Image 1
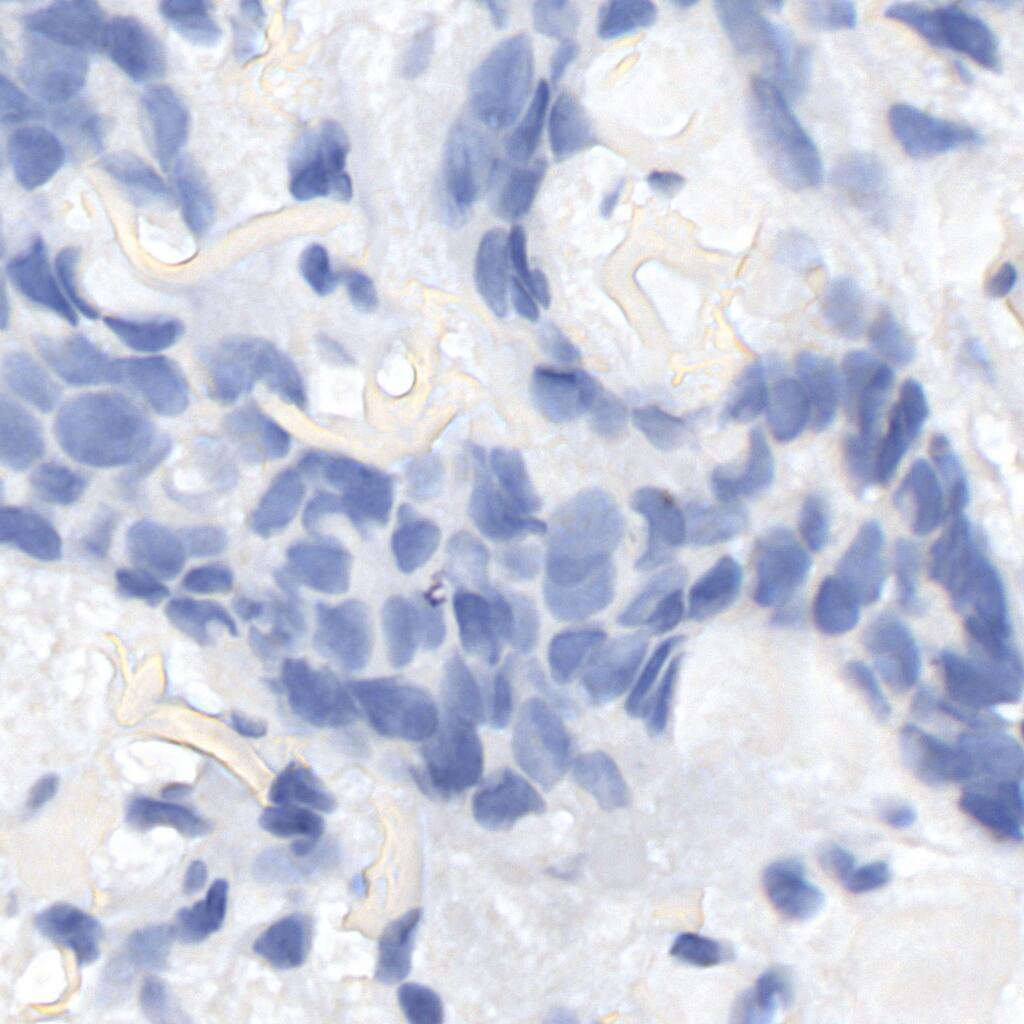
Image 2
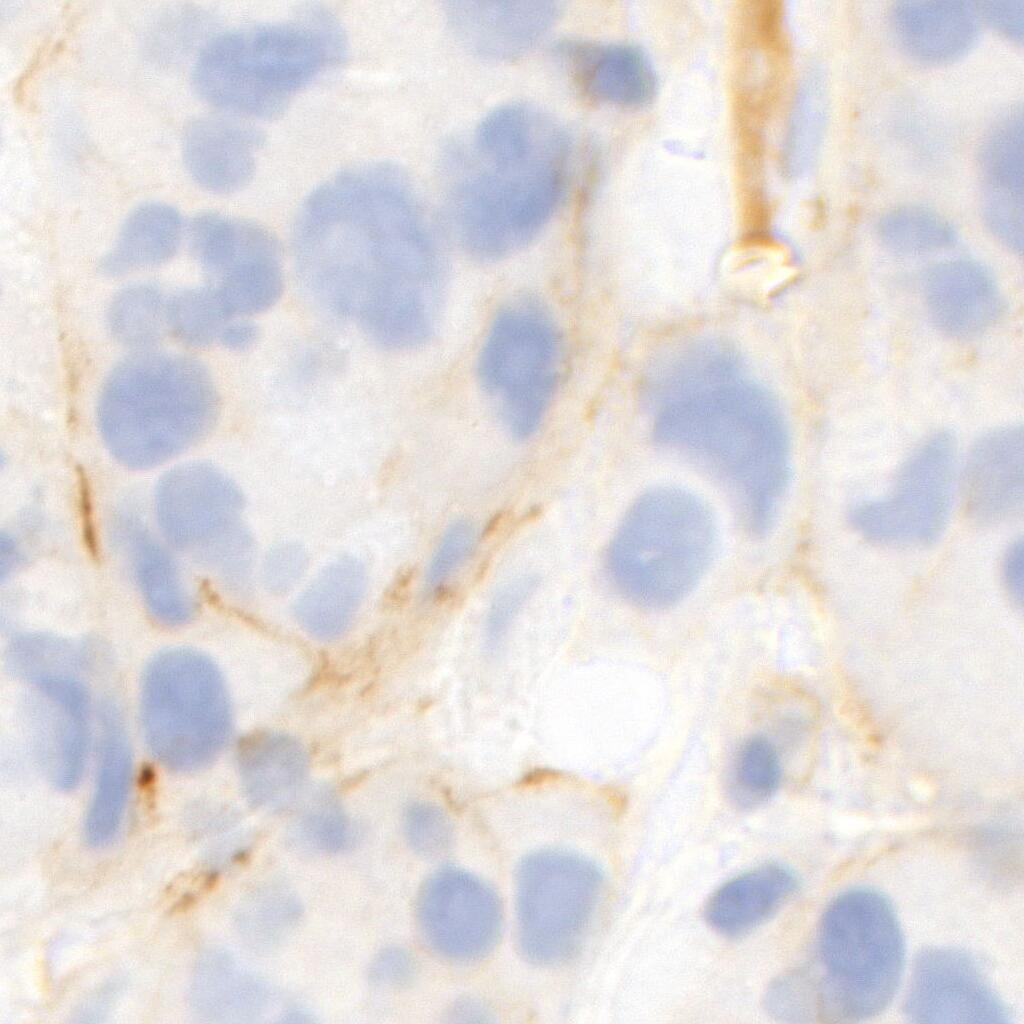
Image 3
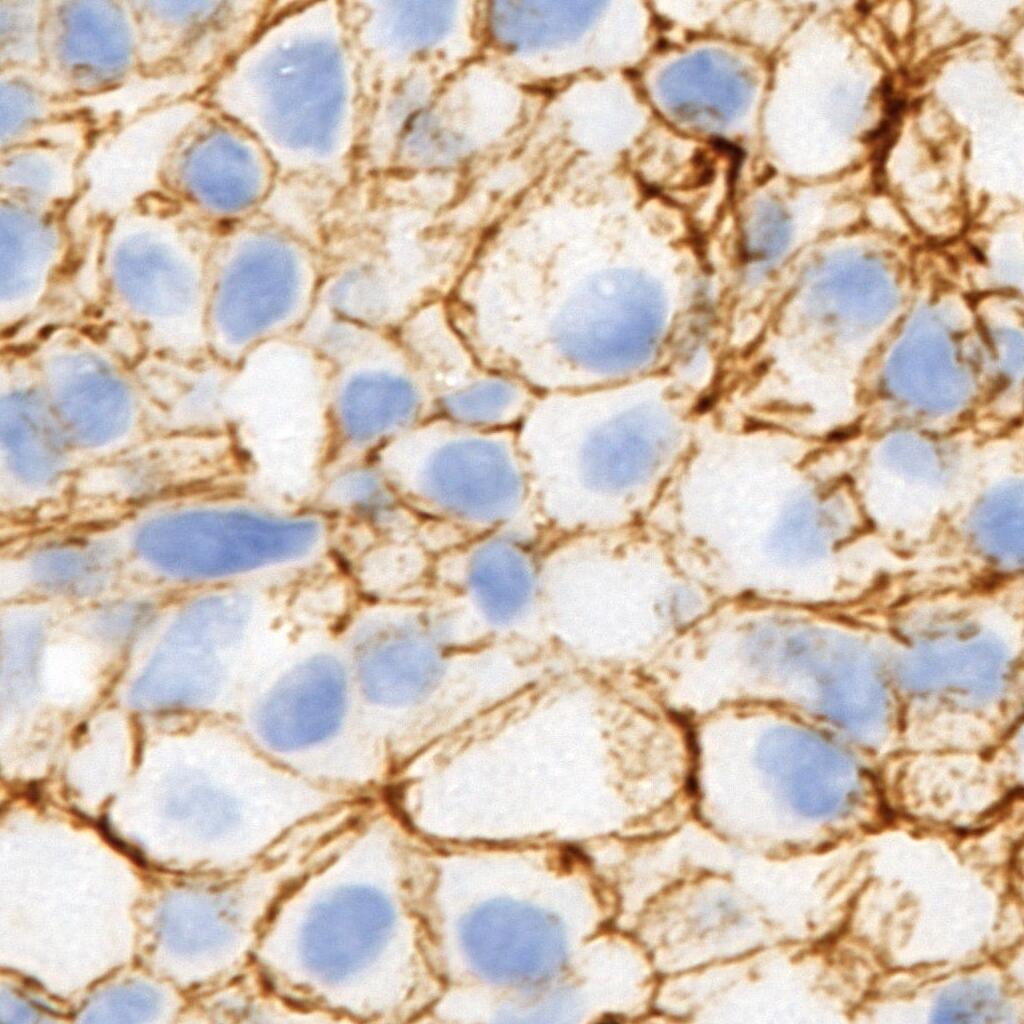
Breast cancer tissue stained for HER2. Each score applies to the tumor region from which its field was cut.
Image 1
{"region_her2_score": "0", "interpretation": "negative"}
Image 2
{"region_her2_score": "1+", "interpretation": "negative"}
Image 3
{"region_her2_ihc_score": "2+", "interpretation": "equivocal"}